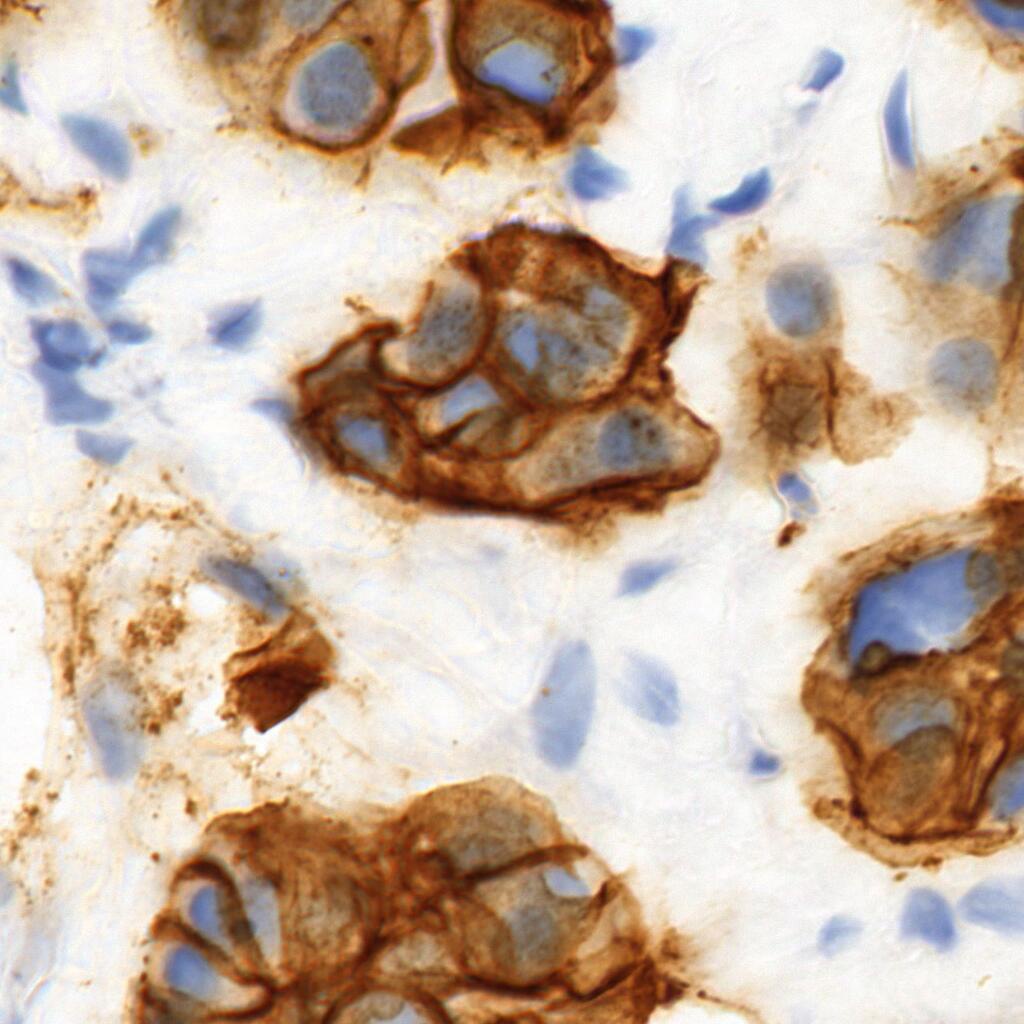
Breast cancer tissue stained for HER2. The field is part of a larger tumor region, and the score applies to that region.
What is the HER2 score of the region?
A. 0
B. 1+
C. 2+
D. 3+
D. 3+